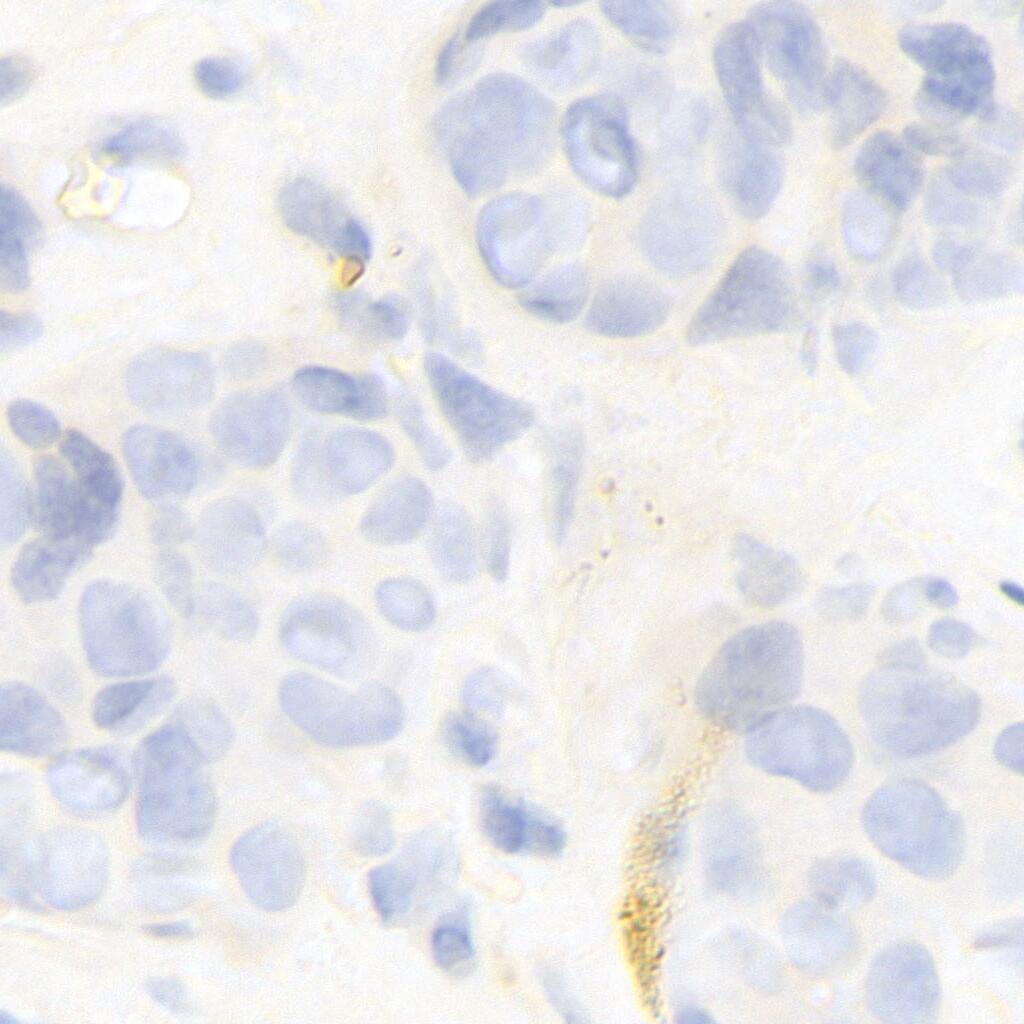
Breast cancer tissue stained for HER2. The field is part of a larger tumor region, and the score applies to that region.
The region scores 0, which is negative.